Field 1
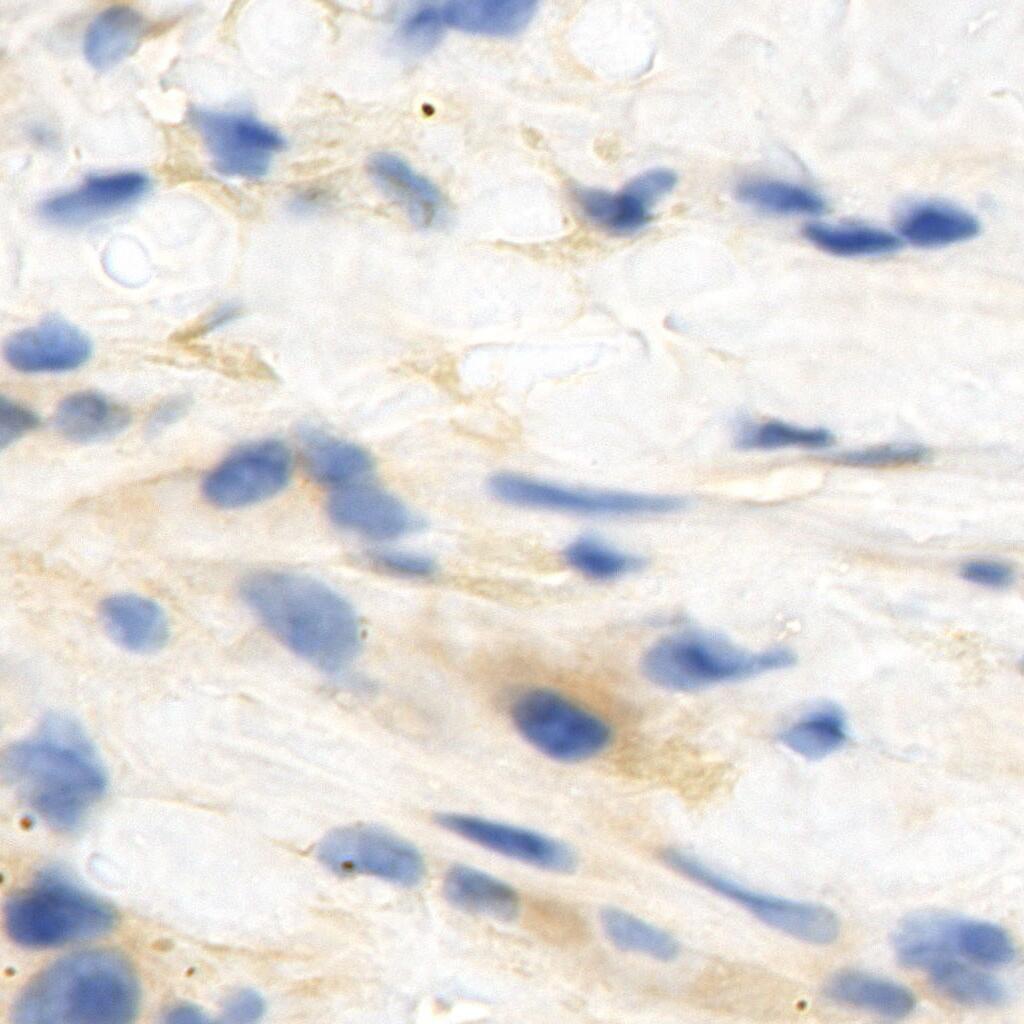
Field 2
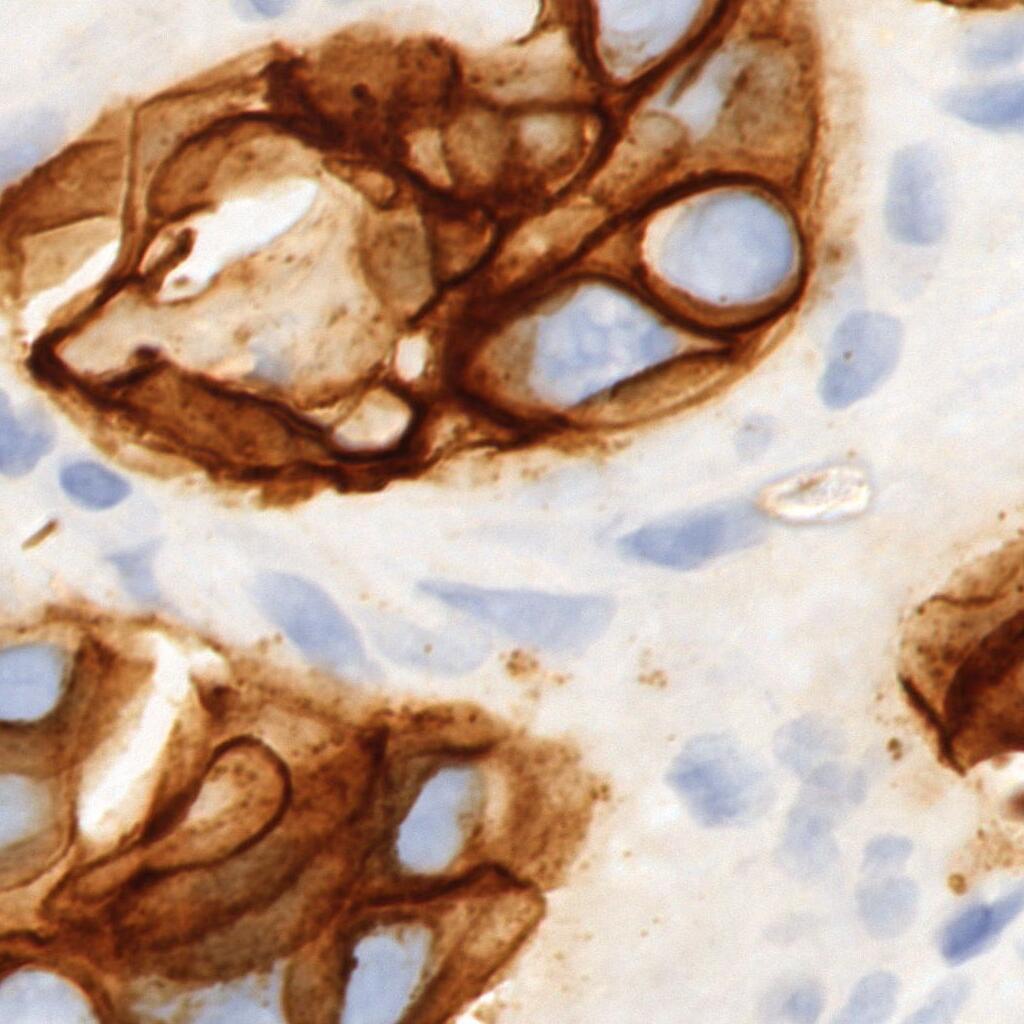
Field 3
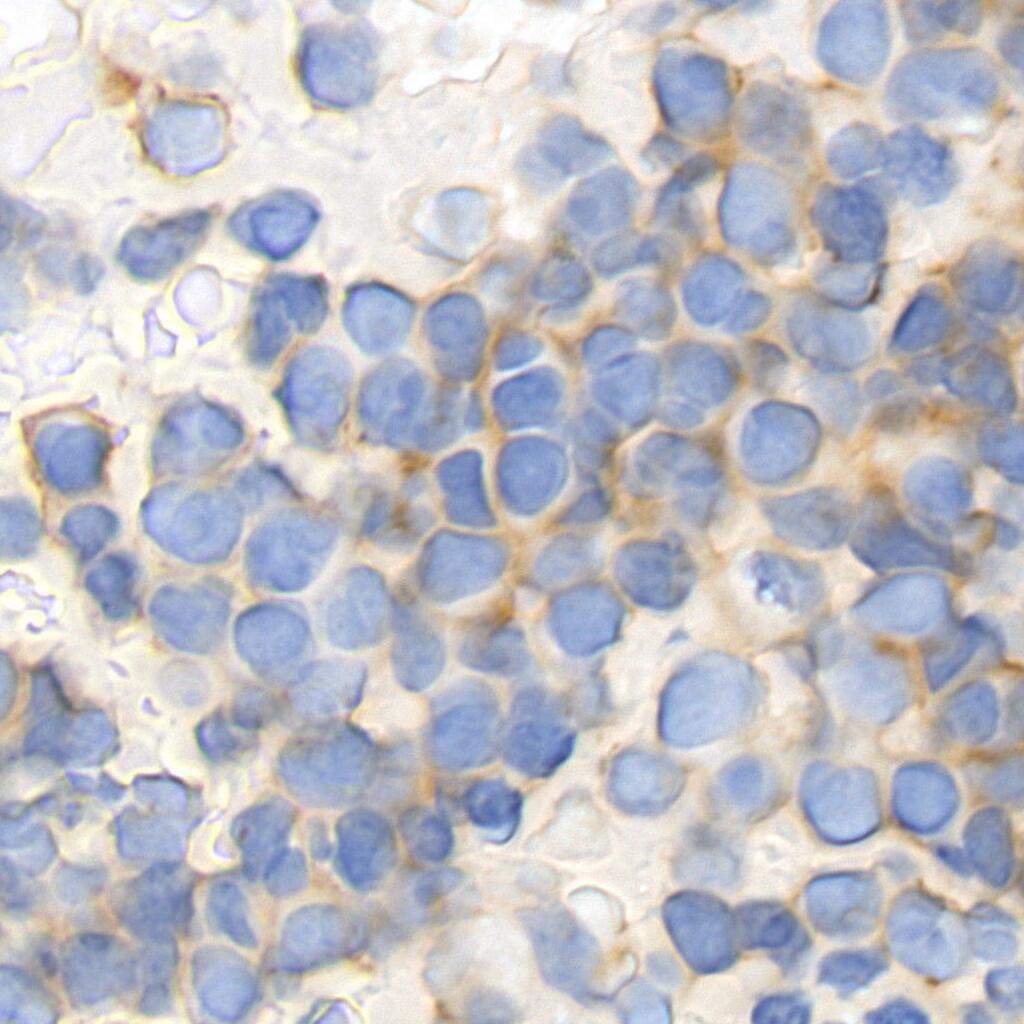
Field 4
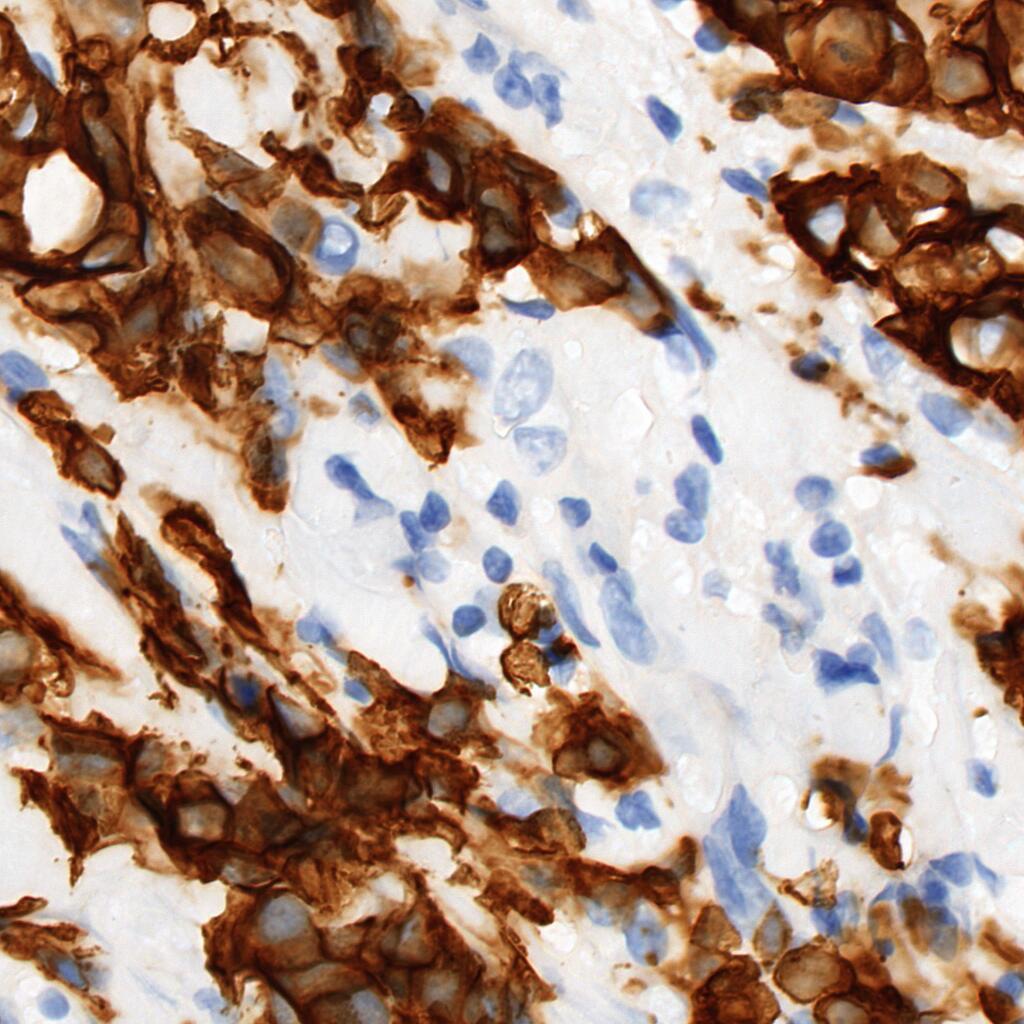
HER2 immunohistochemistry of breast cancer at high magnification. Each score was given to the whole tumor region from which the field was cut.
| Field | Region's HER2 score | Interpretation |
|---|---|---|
| 1 | 0 | negative |
| 2 | 3+ | positive |
| 3 | 1+ | negative |
| 4 | 3+ | positive |